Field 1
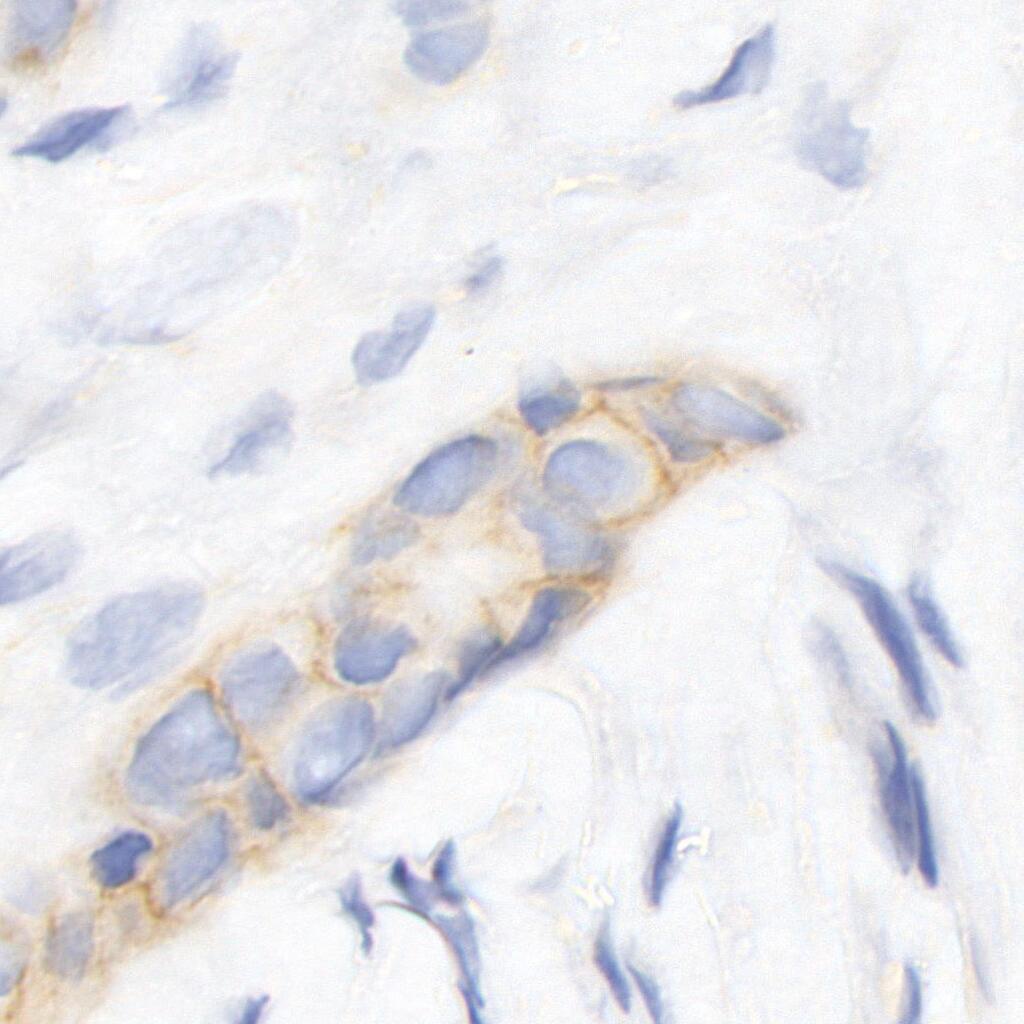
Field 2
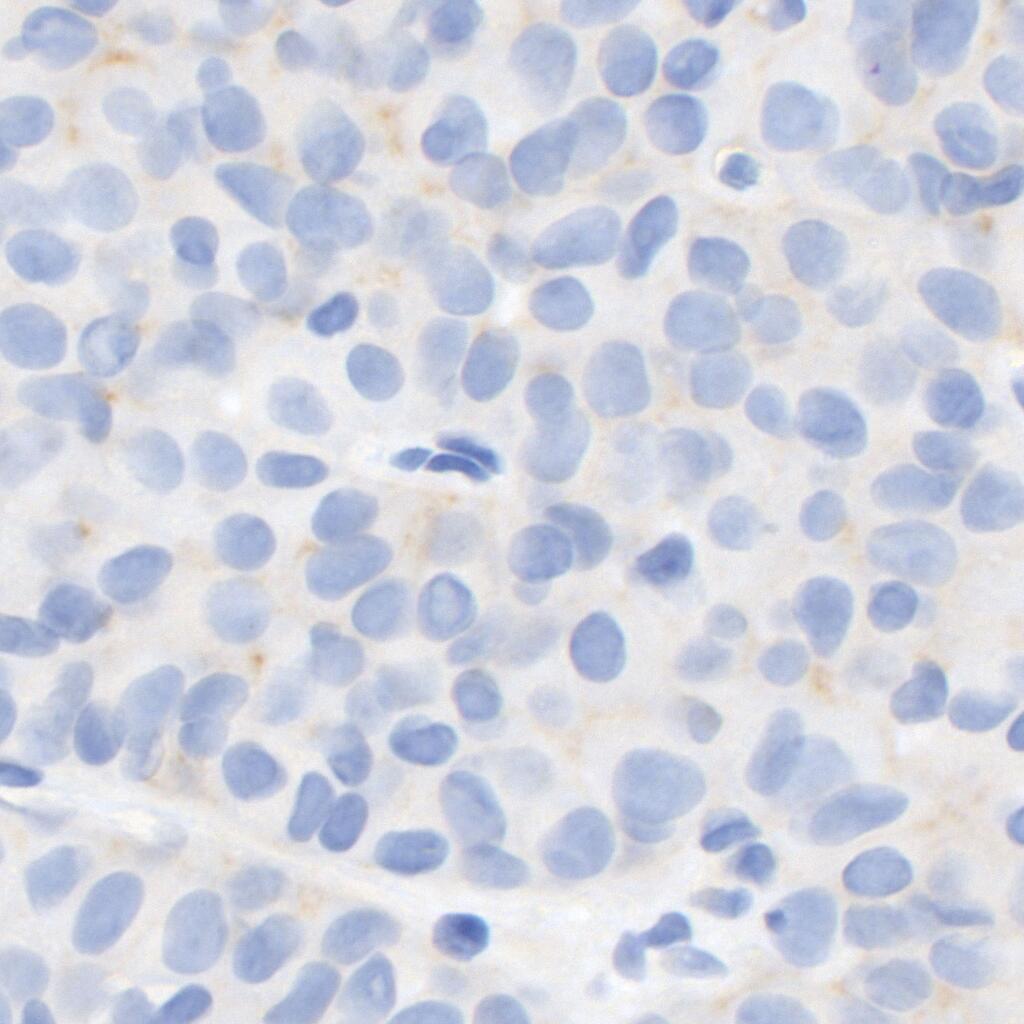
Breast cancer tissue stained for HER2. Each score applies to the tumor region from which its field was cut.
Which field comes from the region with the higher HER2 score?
The region of Field 1 (1+) scores higher than the region of Field 2 (0).
Field 1: negative.
Field 2: negative.